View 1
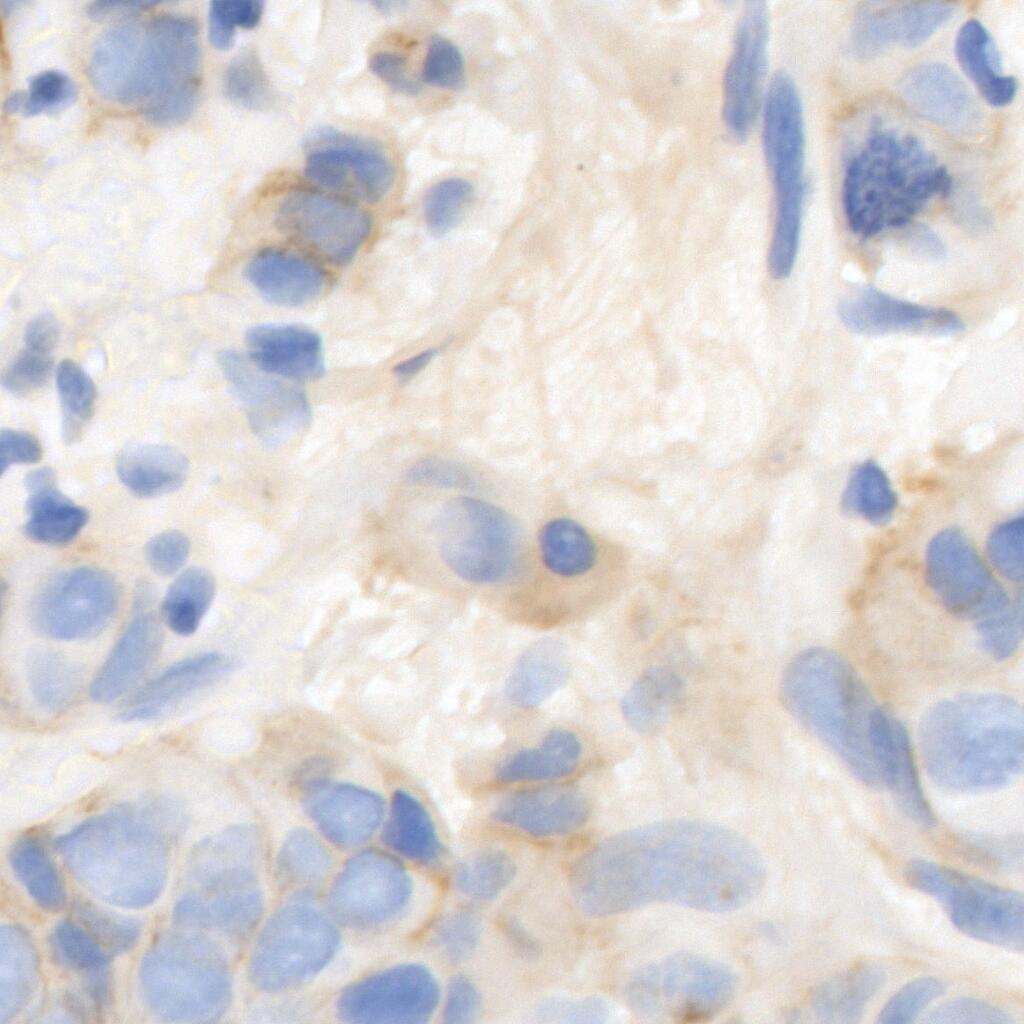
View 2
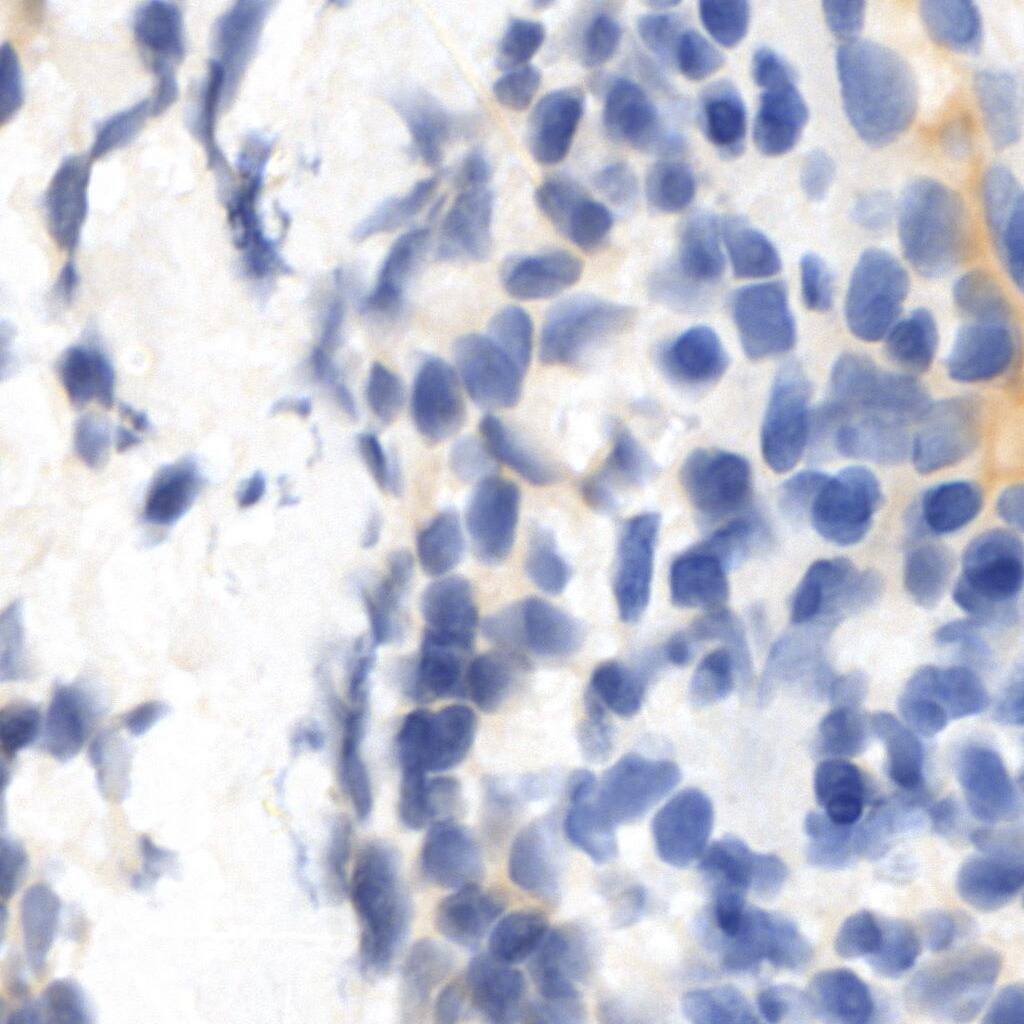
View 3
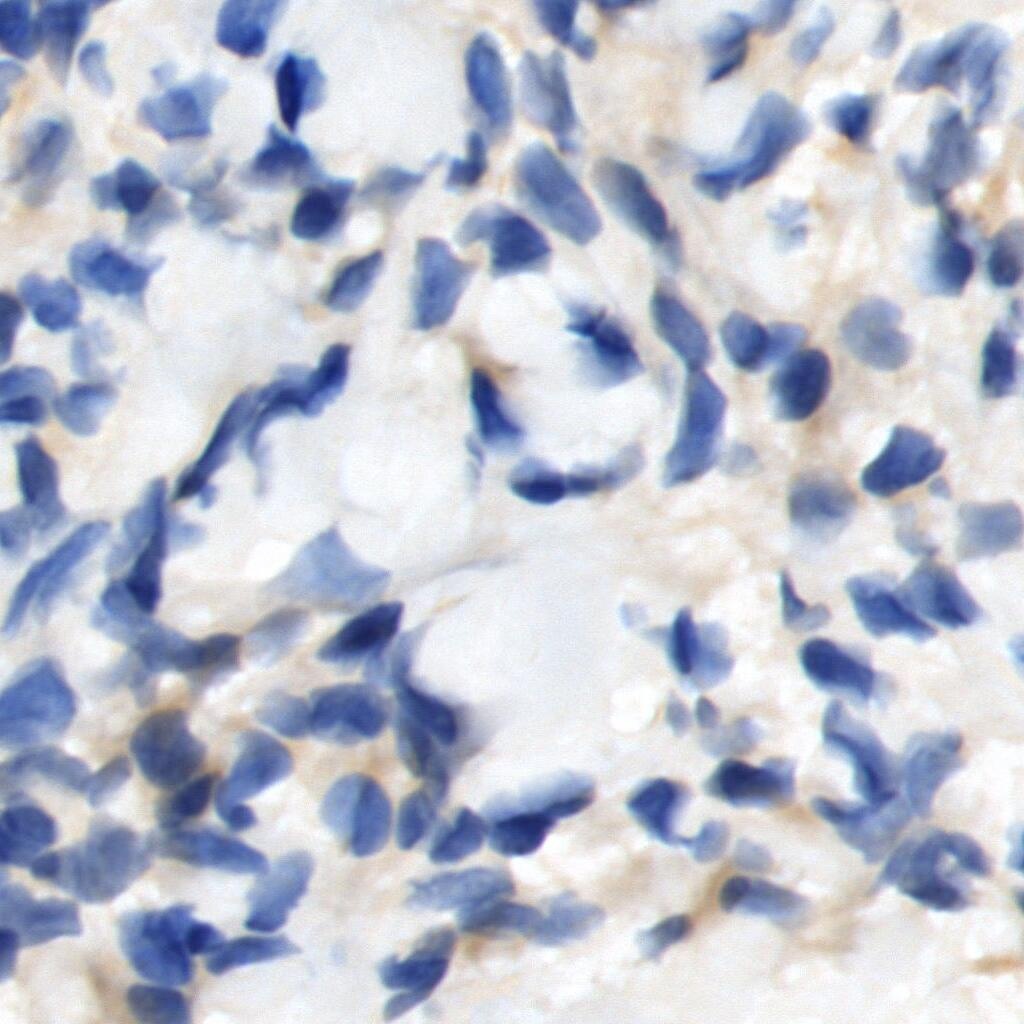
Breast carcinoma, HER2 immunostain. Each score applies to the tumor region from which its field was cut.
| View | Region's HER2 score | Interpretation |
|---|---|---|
| 1 | 1+ | negative |
| 2 | 0 | negative |
| 3 | 0 | negative |